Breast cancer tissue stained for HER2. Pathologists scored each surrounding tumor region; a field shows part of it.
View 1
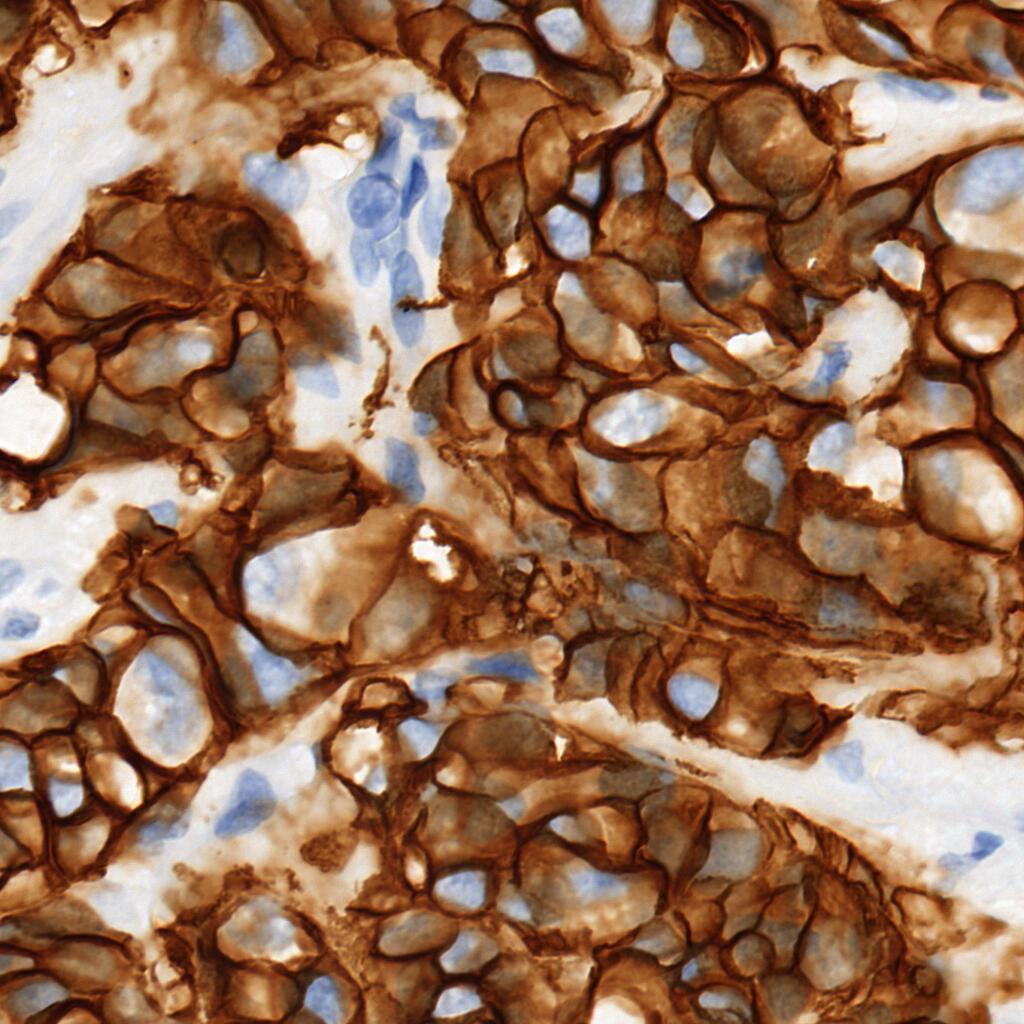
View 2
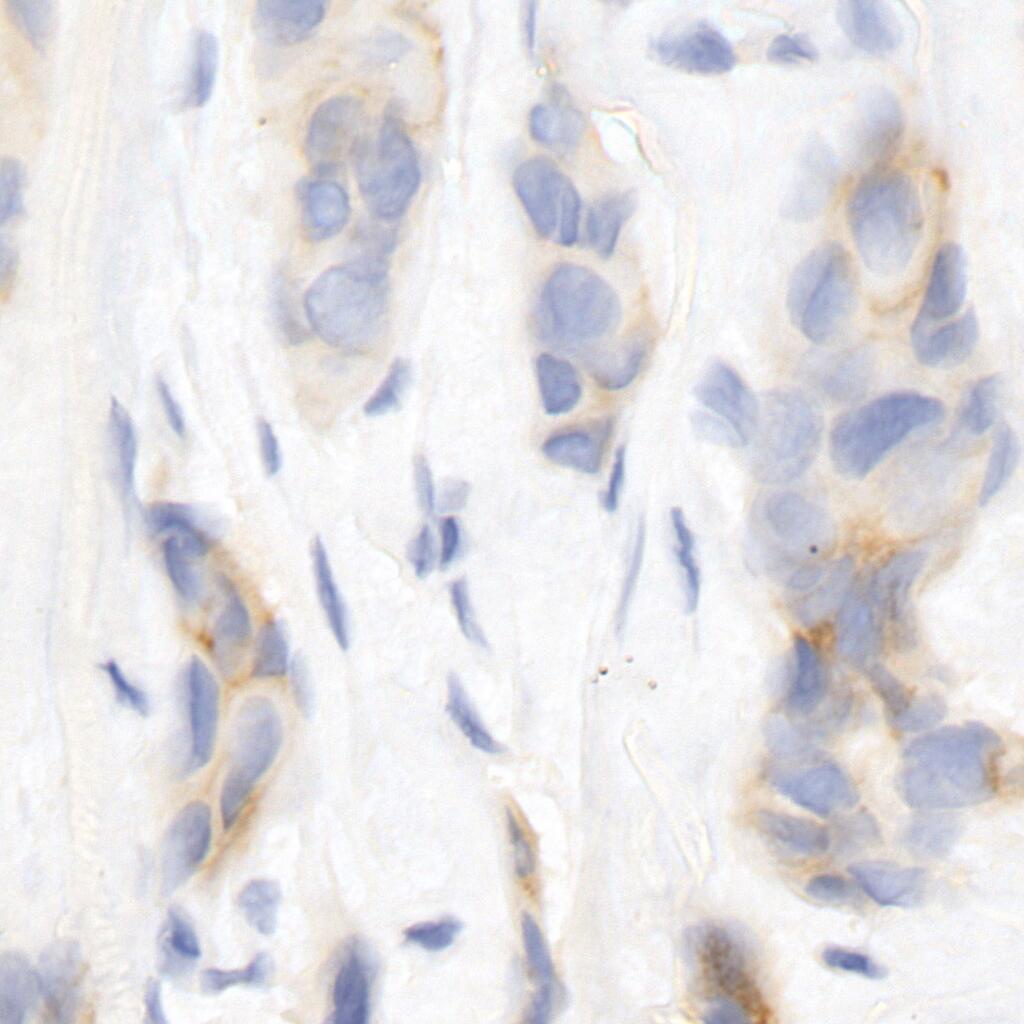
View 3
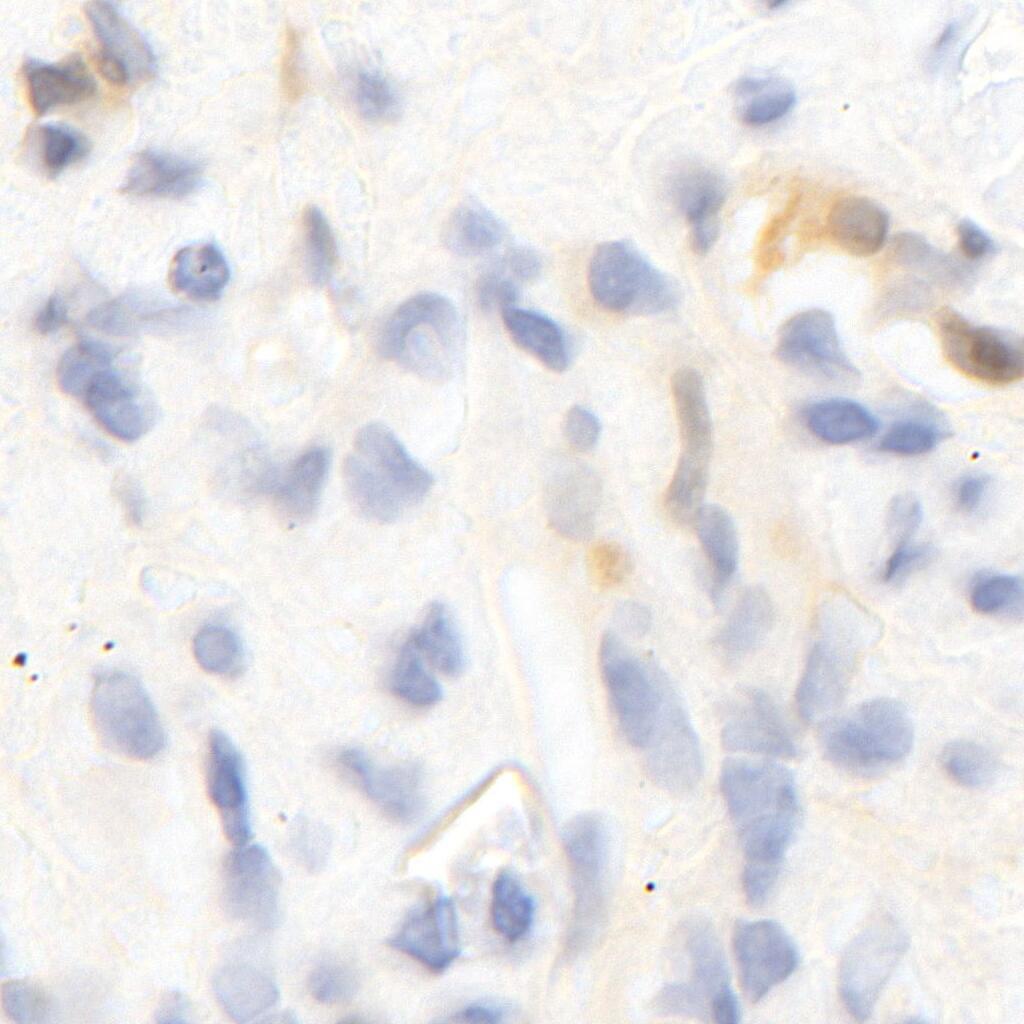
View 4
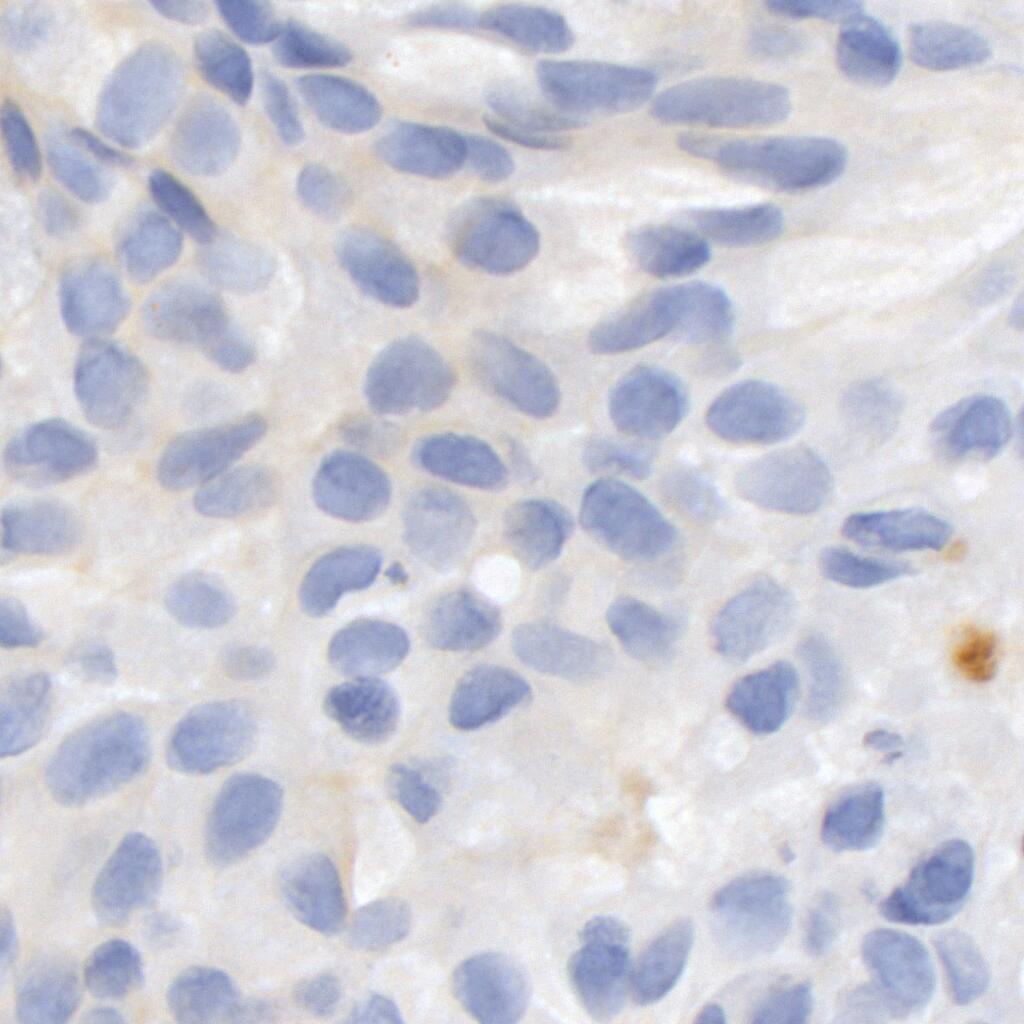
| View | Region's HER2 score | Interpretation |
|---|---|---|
| 1 | 3+ | positive |
| 2 | 1+ | negative |
| 3 | 0 | negative |
| 4 | 0 | negative |